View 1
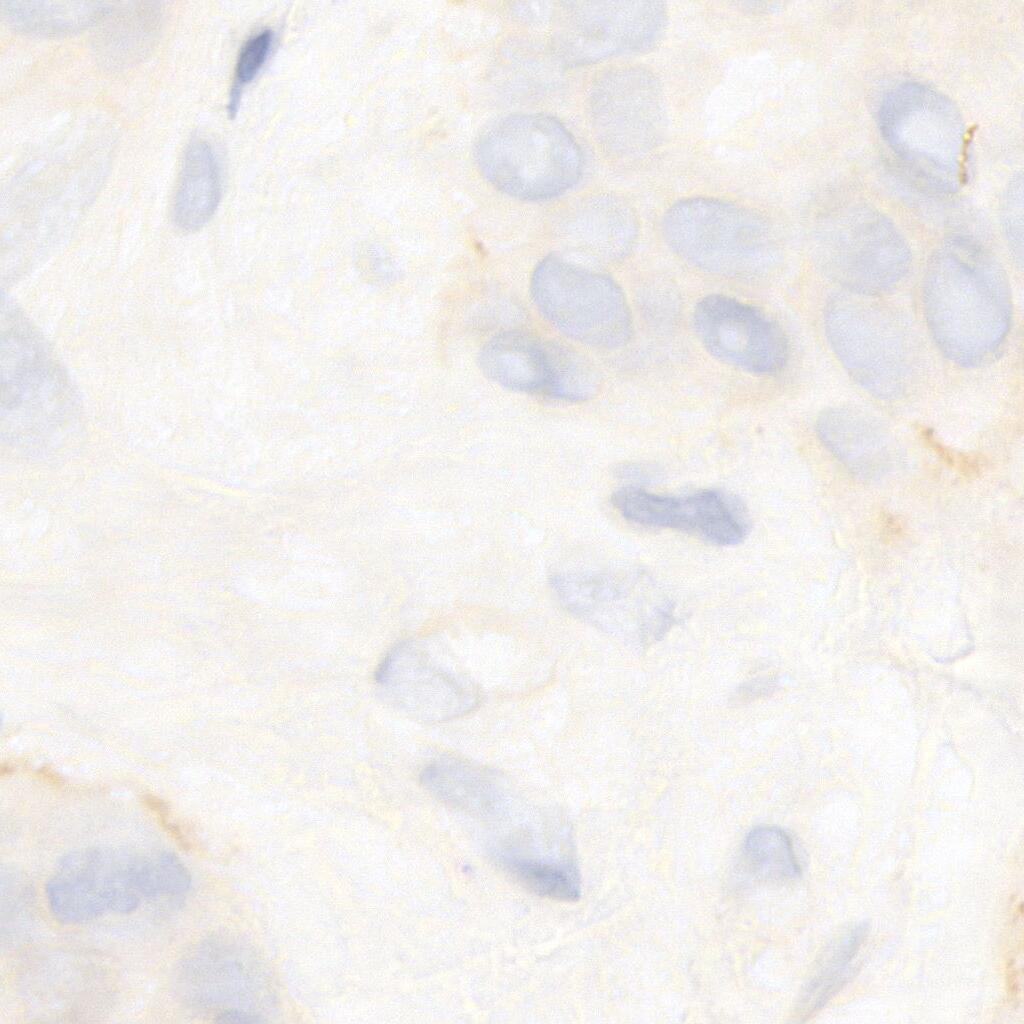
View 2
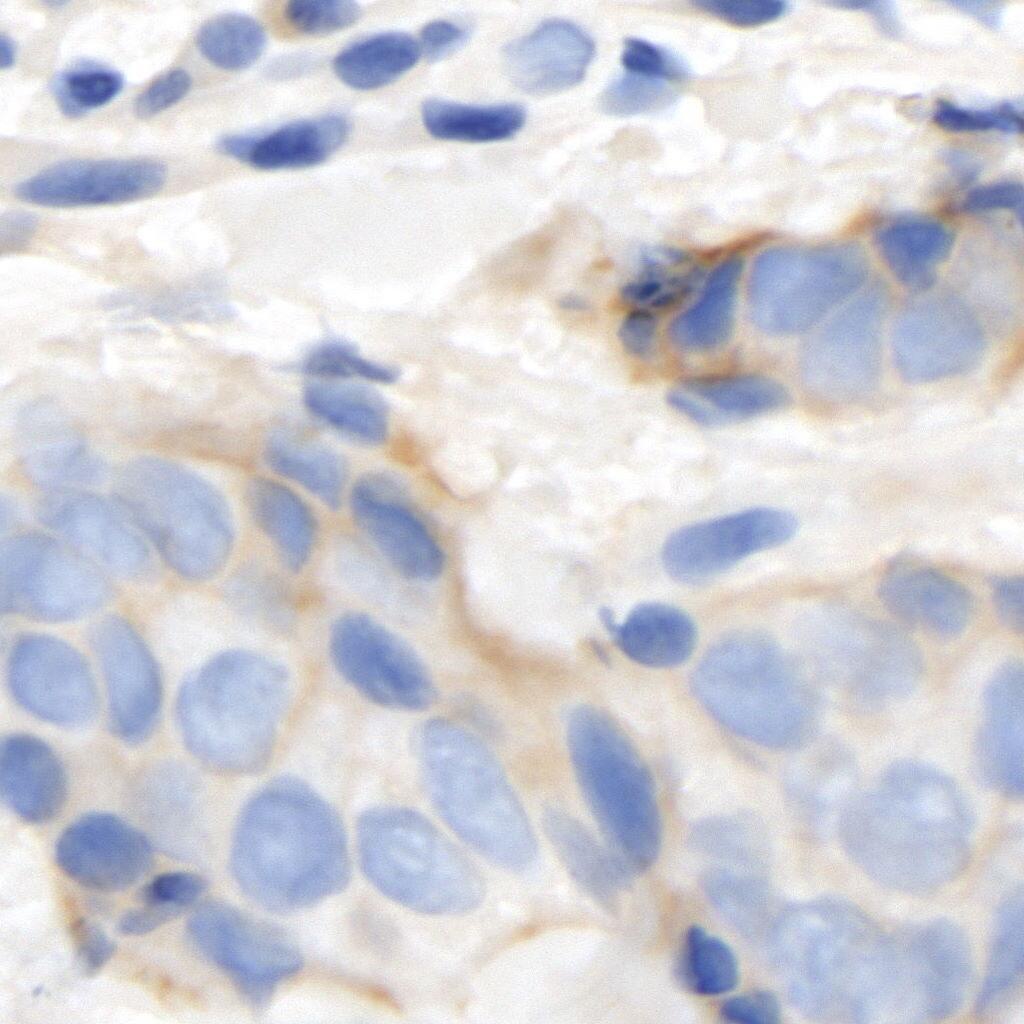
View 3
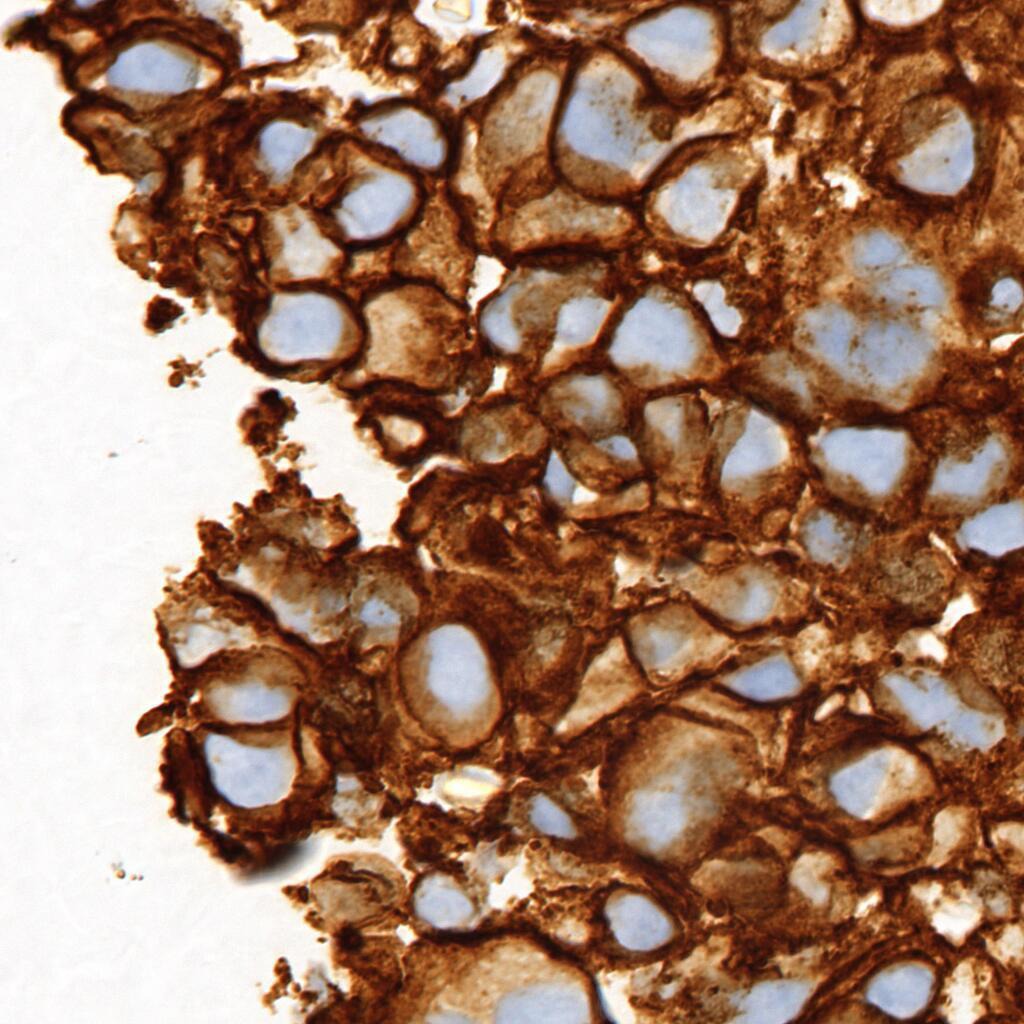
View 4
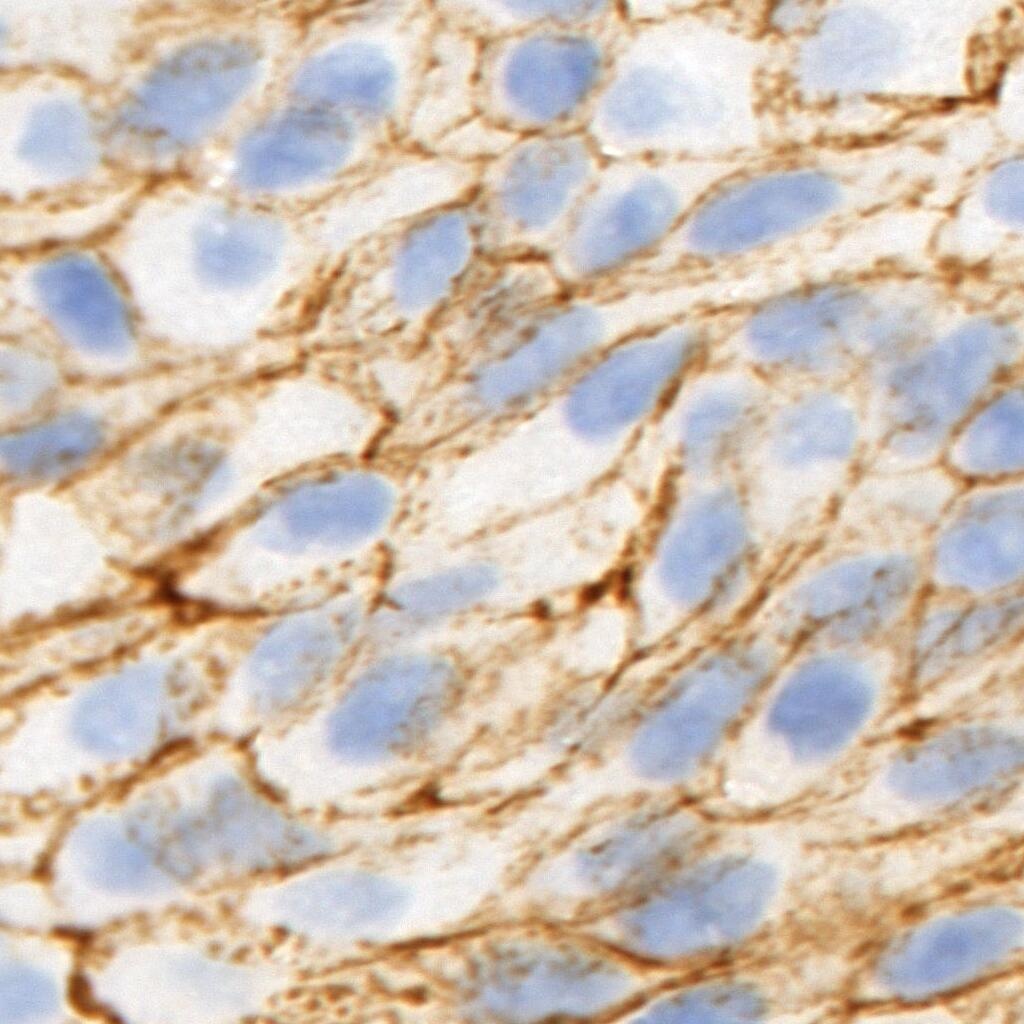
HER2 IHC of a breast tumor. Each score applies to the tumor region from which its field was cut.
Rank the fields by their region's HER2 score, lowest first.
View 1 (0), View 2 (1+), View 4 (2+), View 3 (3+).
View 1: negative.
View 2: negative.
View 3: positive.
View 4: equivocal.